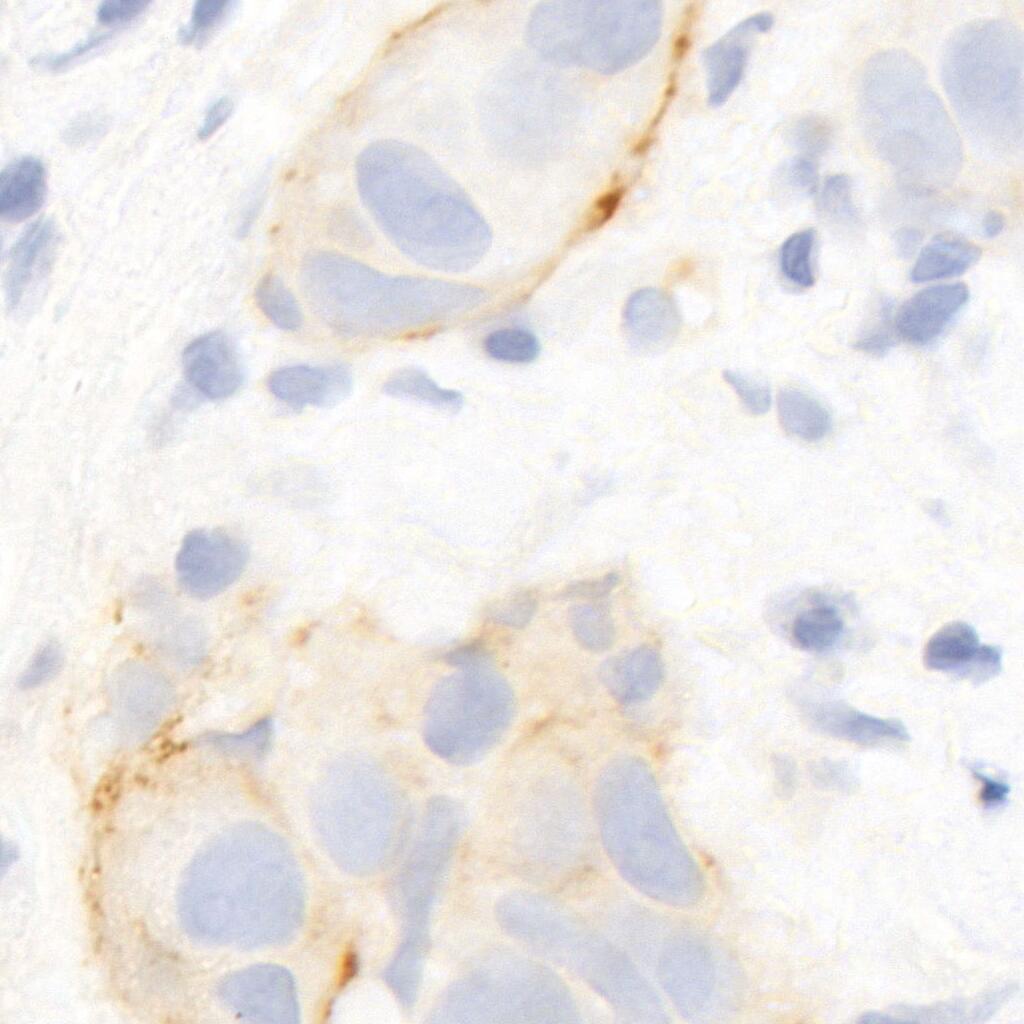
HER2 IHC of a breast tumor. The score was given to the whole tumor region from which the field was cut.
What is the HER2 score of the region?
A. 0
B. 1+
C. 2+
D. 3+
B. 1+